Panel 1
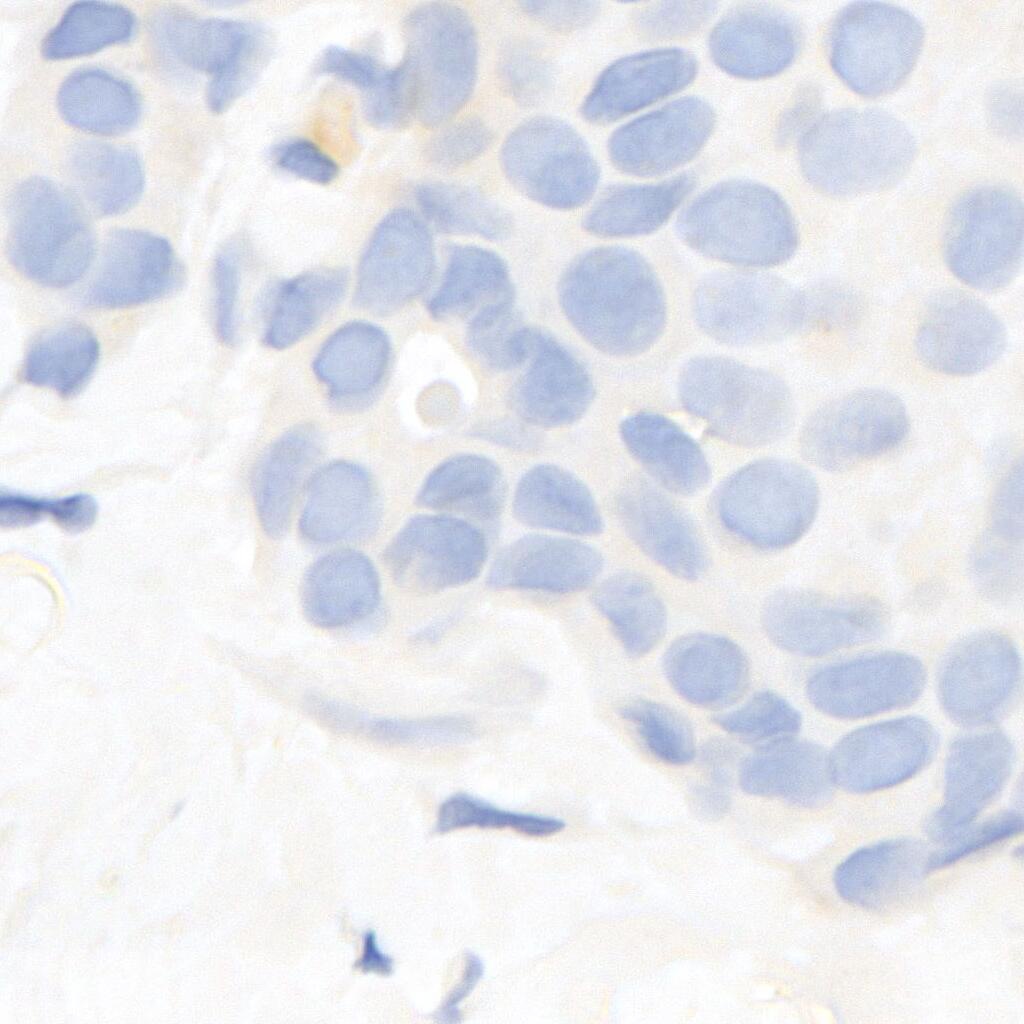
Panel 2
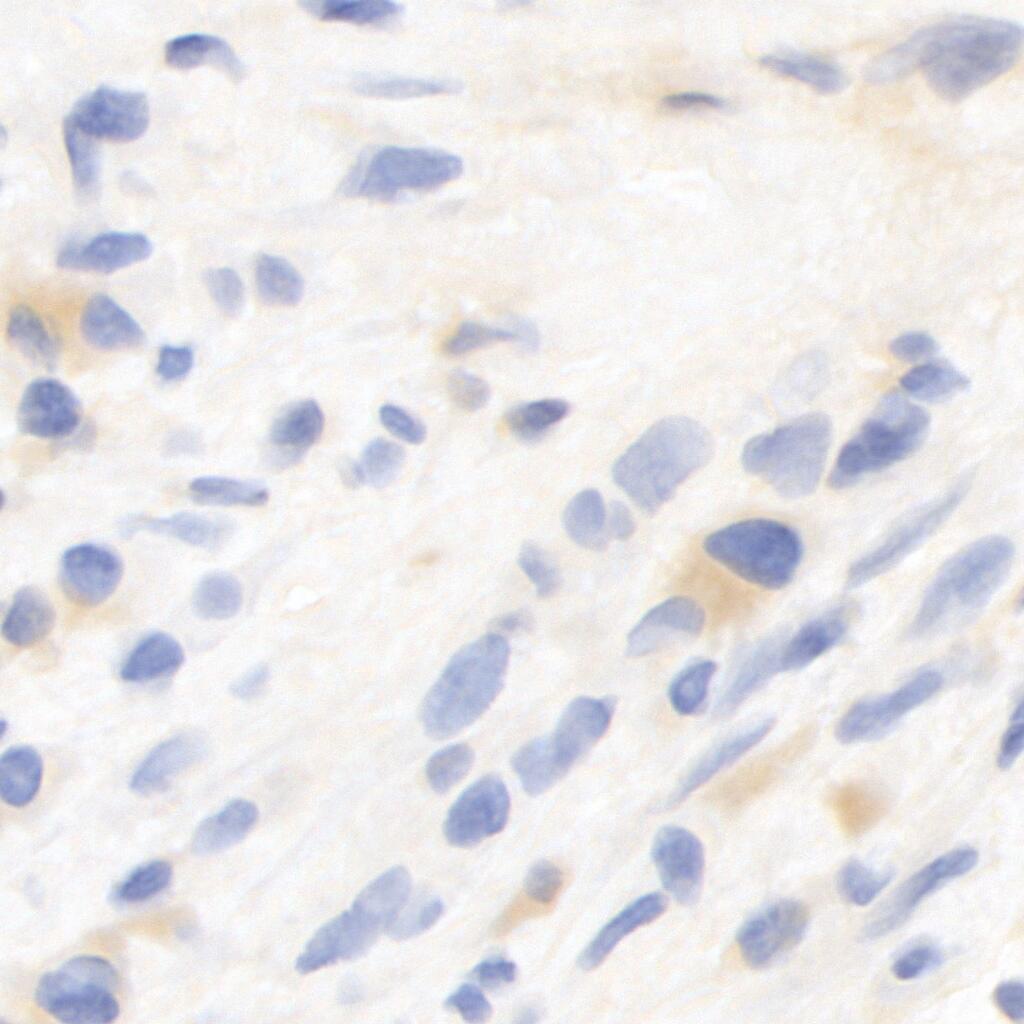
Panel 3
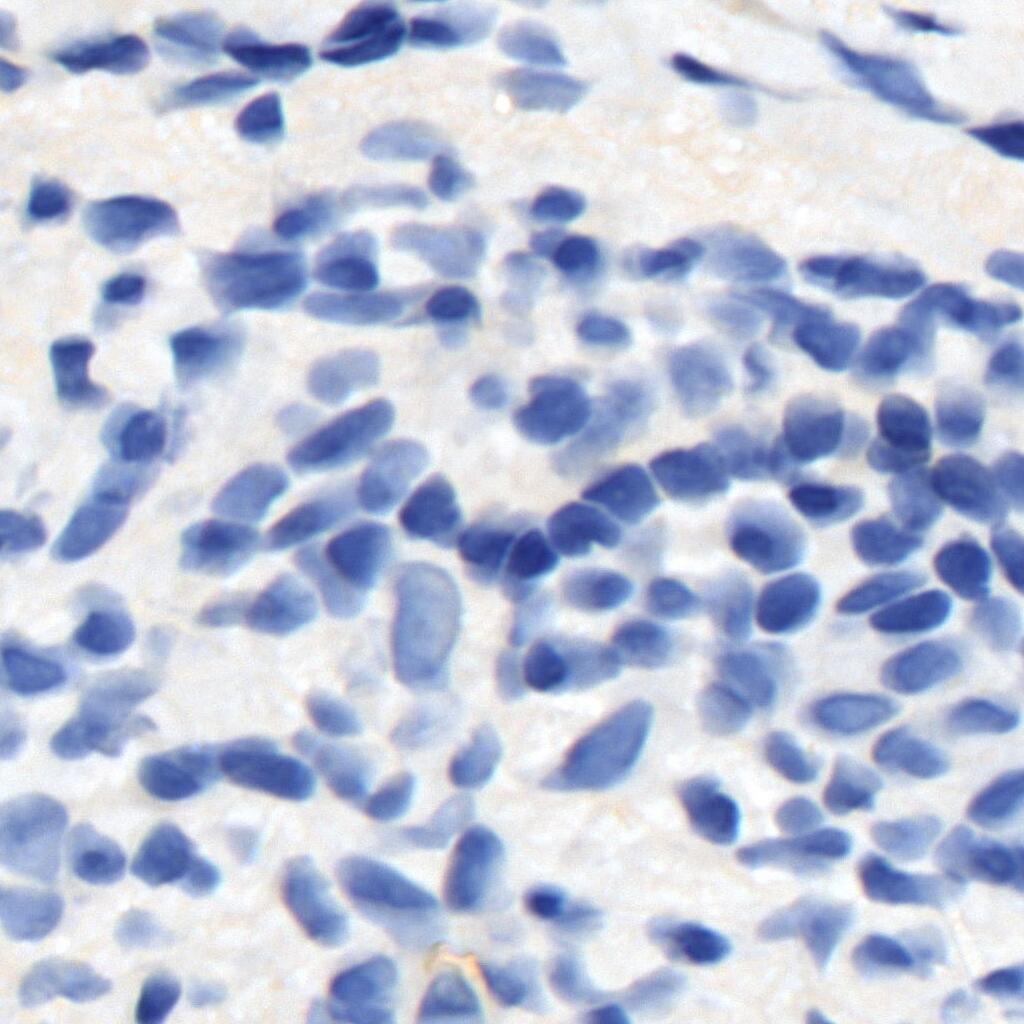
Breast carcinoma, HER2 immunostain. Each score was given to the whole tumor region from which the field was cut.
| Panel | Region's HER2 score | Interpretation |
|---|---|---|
| 1 | 0 | negative |
| 2 | 0 | negative |
| 3 | 0 | negative |